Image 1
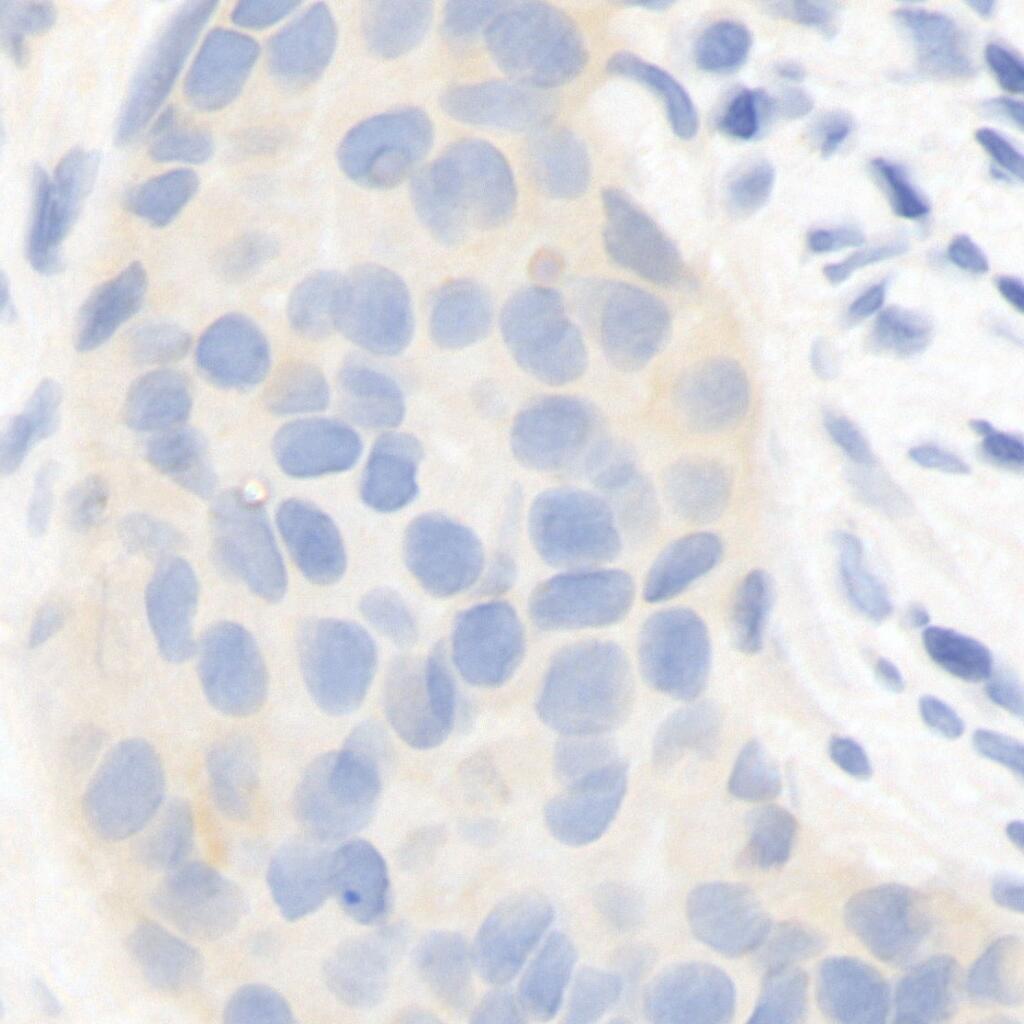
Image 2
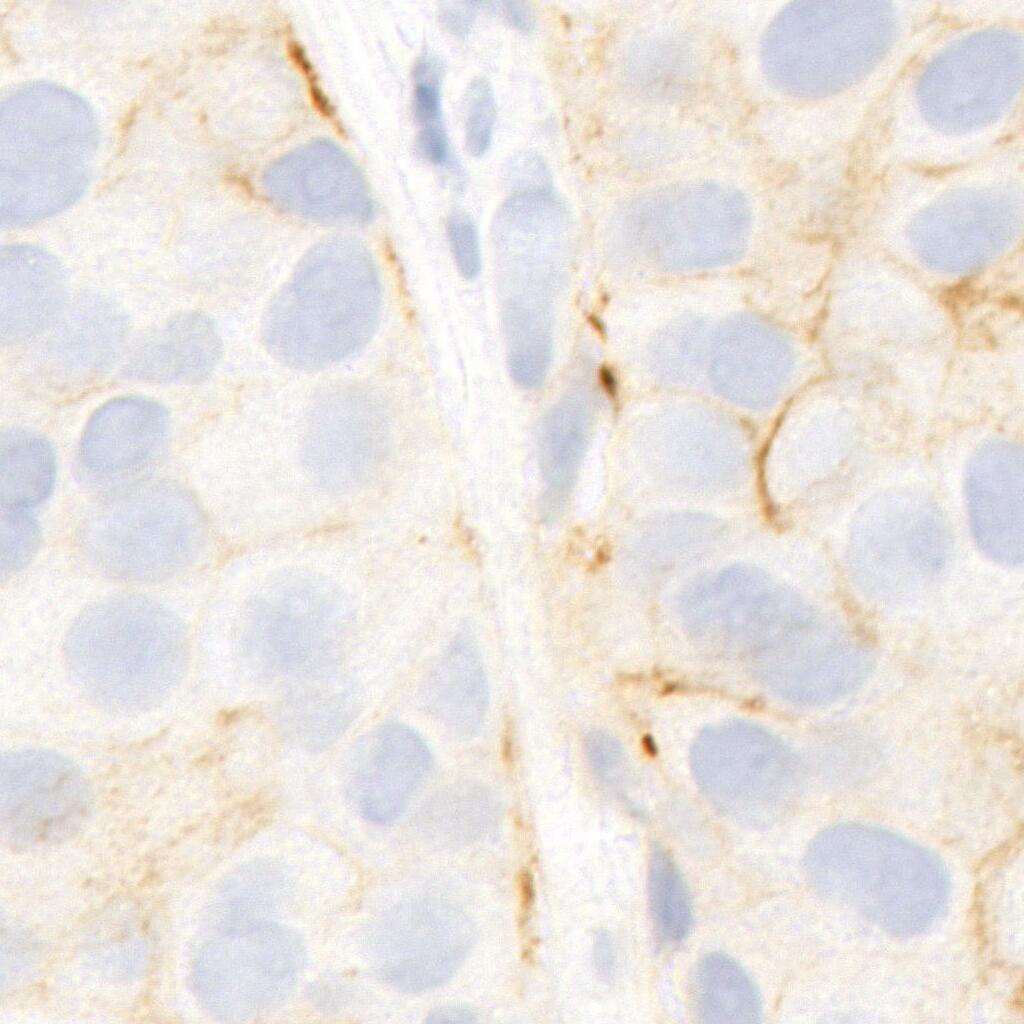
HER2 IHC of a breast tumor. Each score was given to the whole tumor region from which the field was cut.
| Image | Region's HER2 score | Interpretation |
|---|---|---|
| 1 | 0 | negative |
| 2 | 1+ | negative |